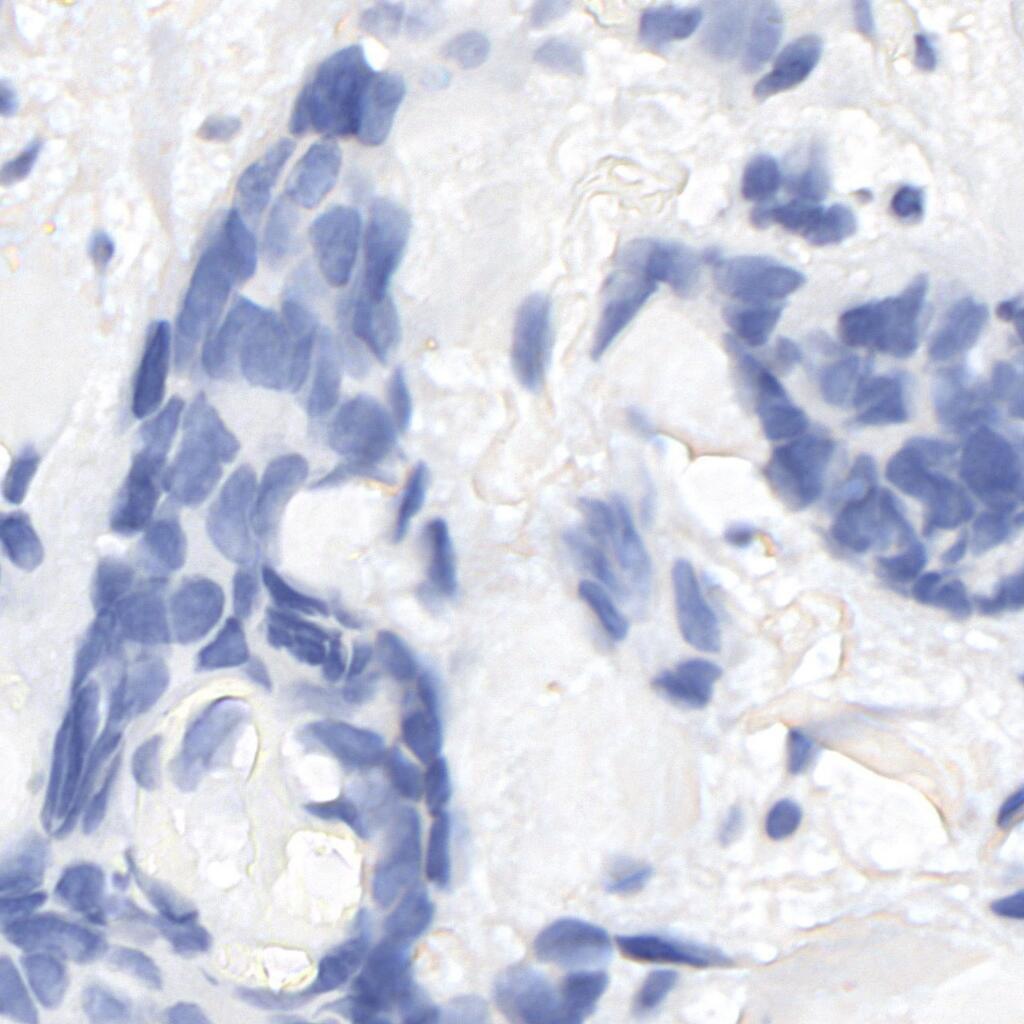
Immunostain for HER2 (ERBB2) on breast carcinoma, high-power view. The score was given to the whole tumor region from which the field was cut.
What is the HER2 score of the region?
The region is negative for HER2 by immunohistochemistry (score 0).